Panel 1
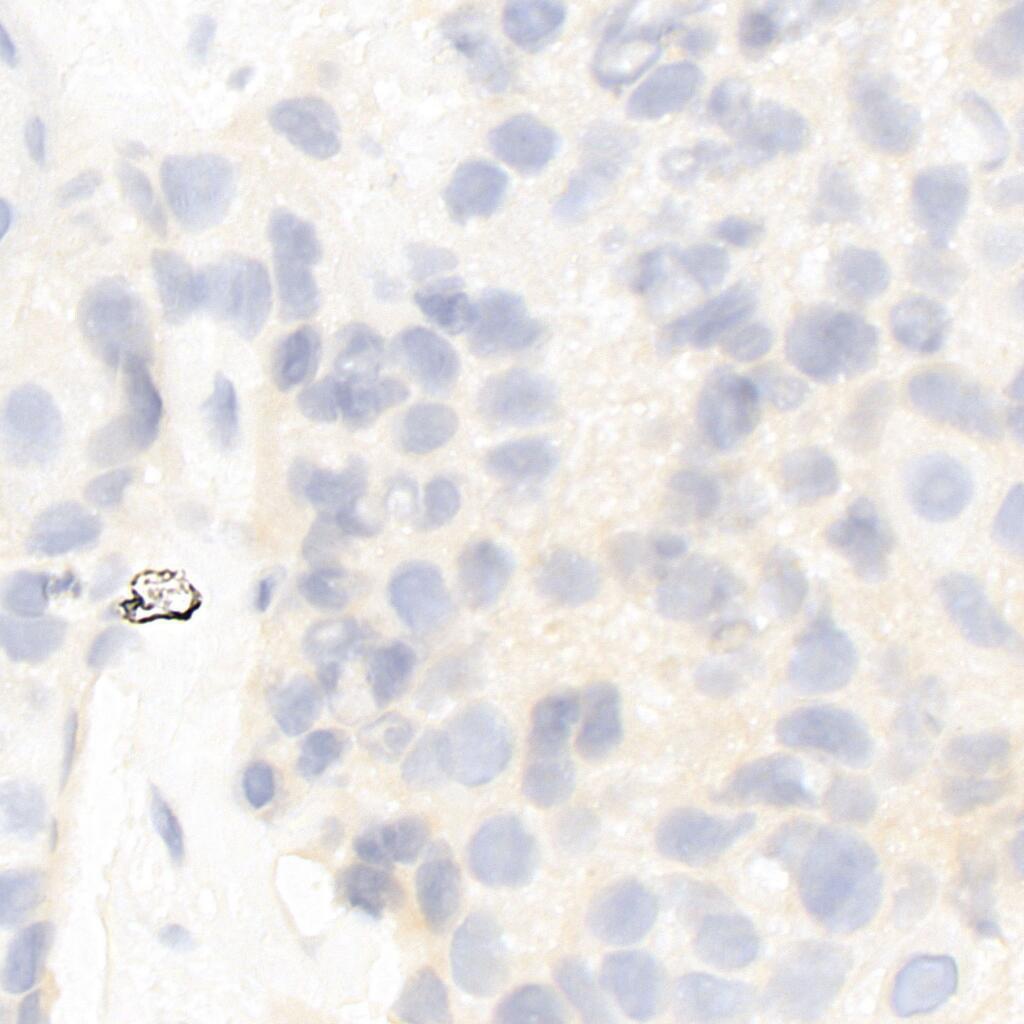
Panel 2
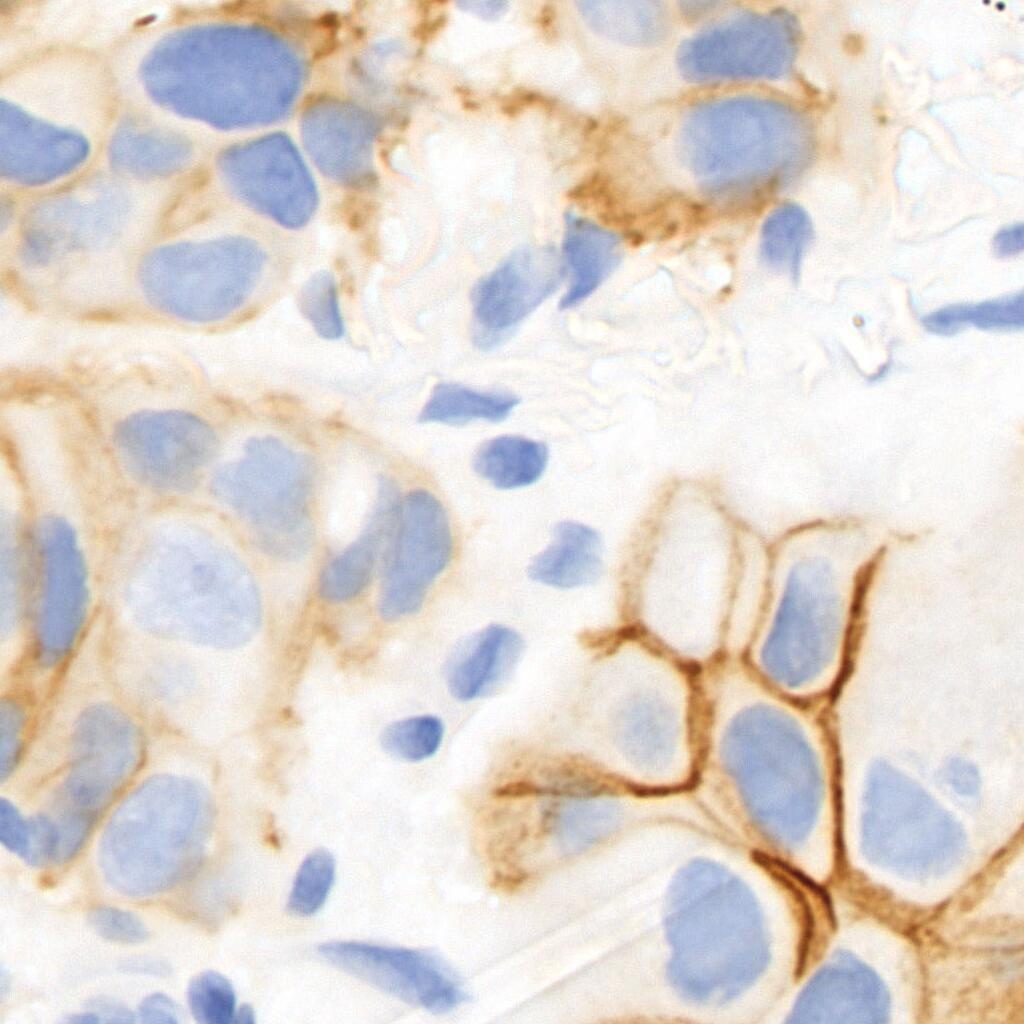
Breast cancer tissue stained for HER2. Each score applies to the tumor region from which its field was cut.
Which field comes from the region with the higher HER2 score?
The region of Panel 2 (2+) scores higher than the region of Panel 1 (0).
Panel 1: negative.
Panel 2: equivocal.